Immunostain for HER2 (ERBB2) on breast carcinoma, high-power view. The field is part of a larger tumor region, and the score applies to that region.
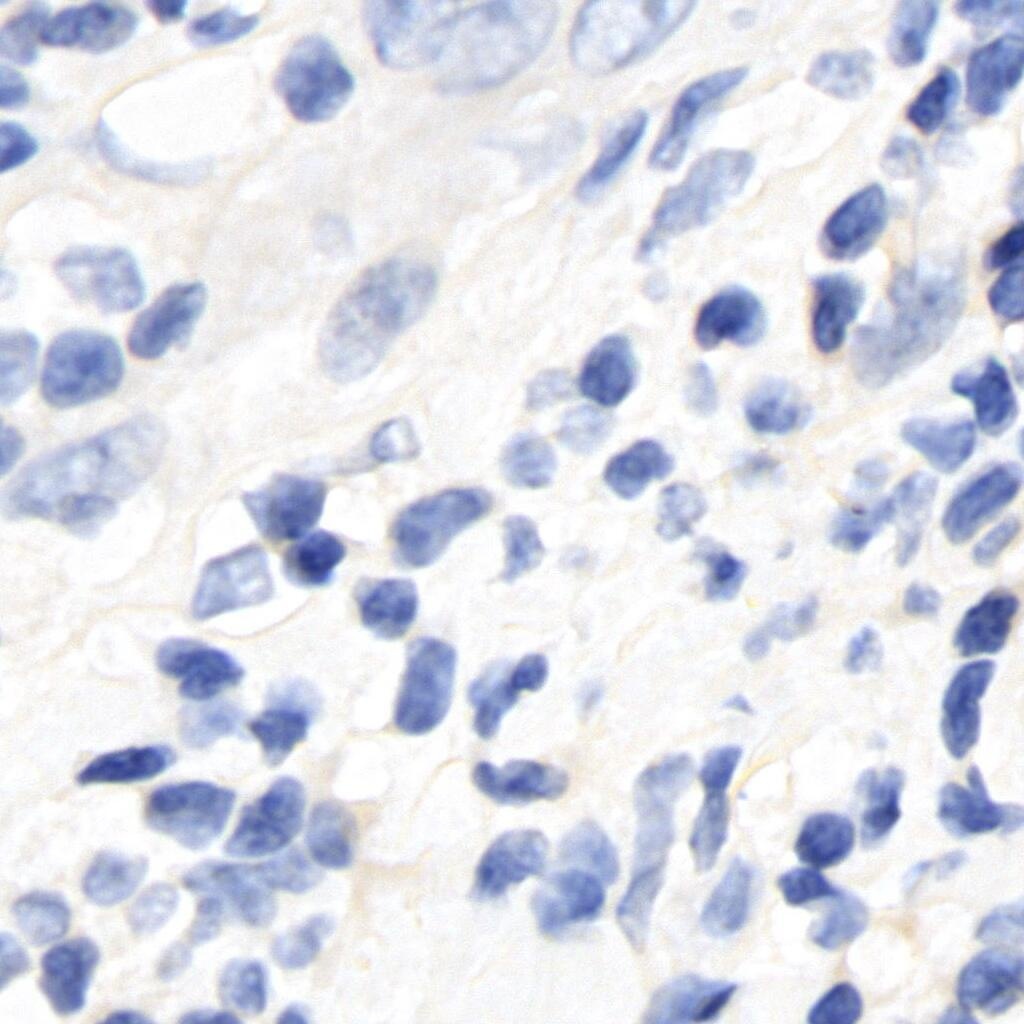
HER2 score of the region: 0
Interpretation: negative